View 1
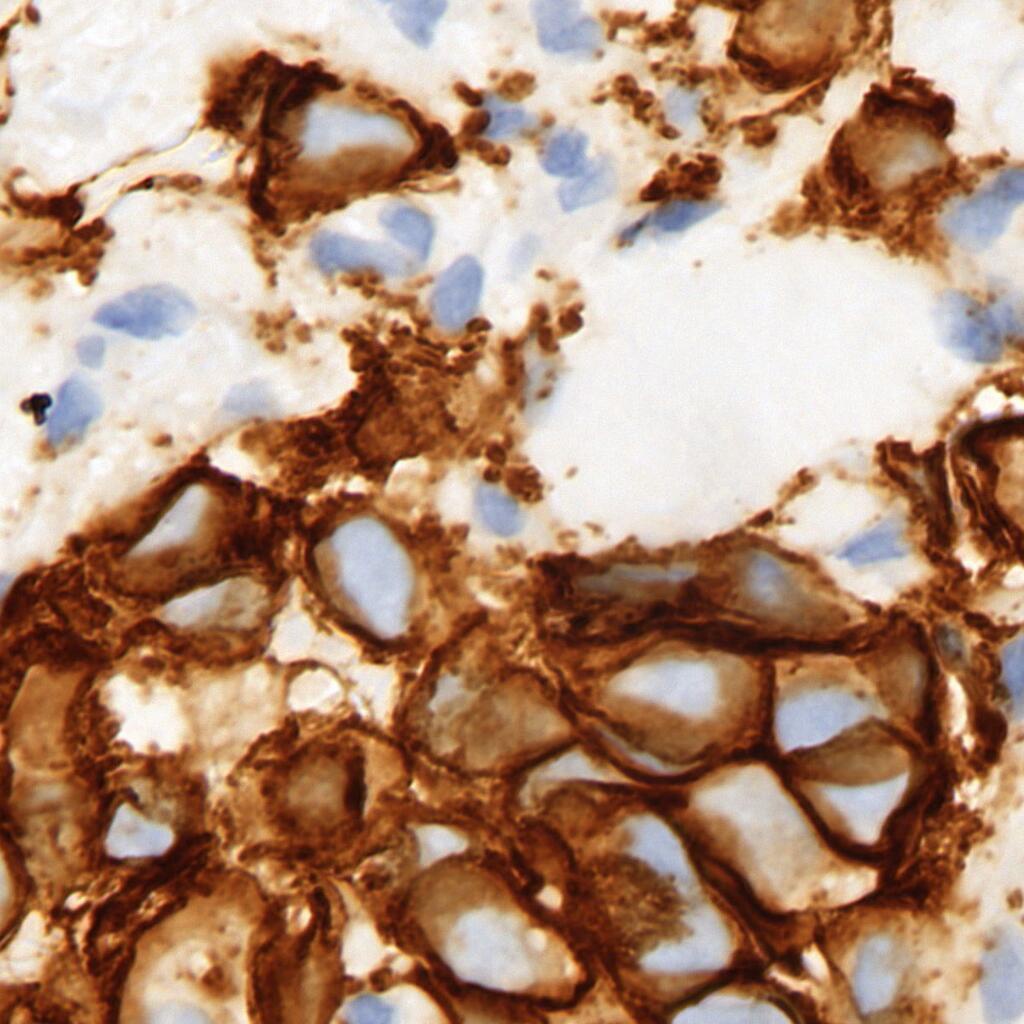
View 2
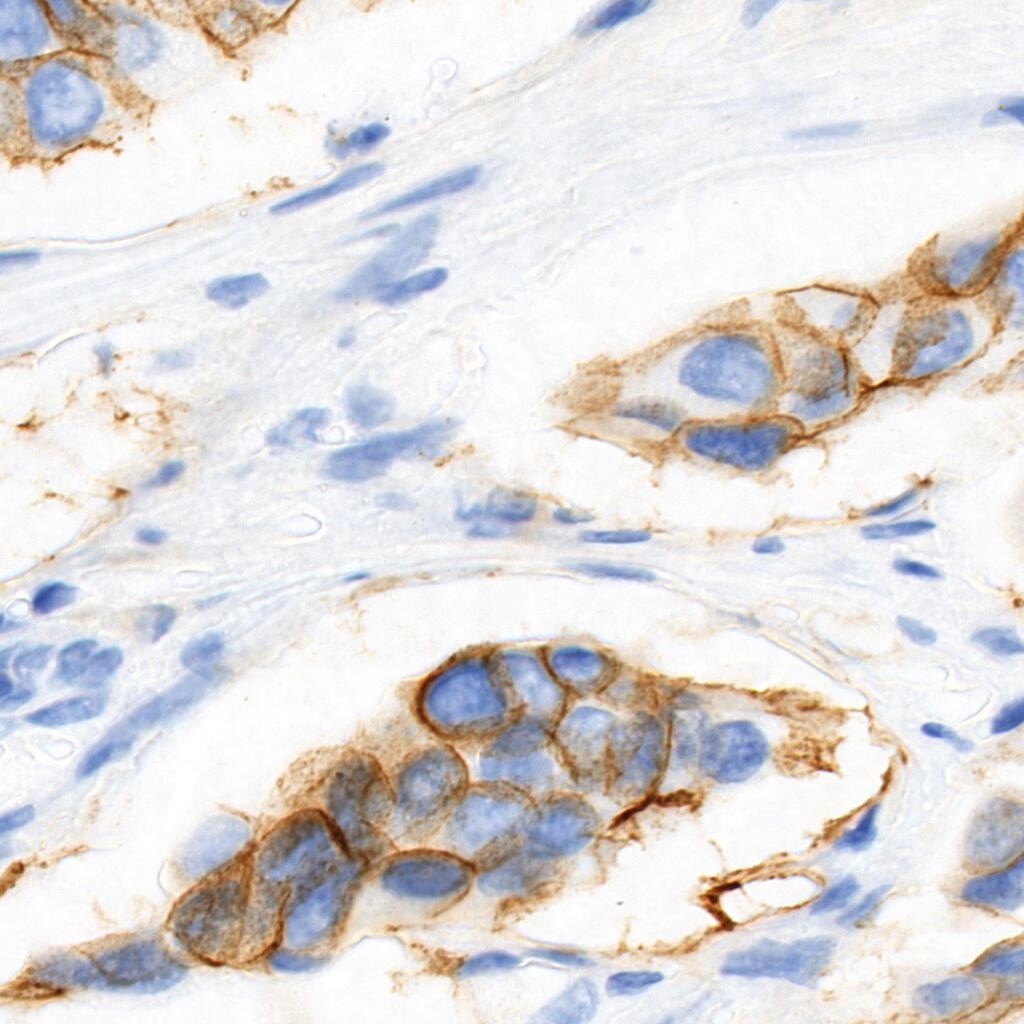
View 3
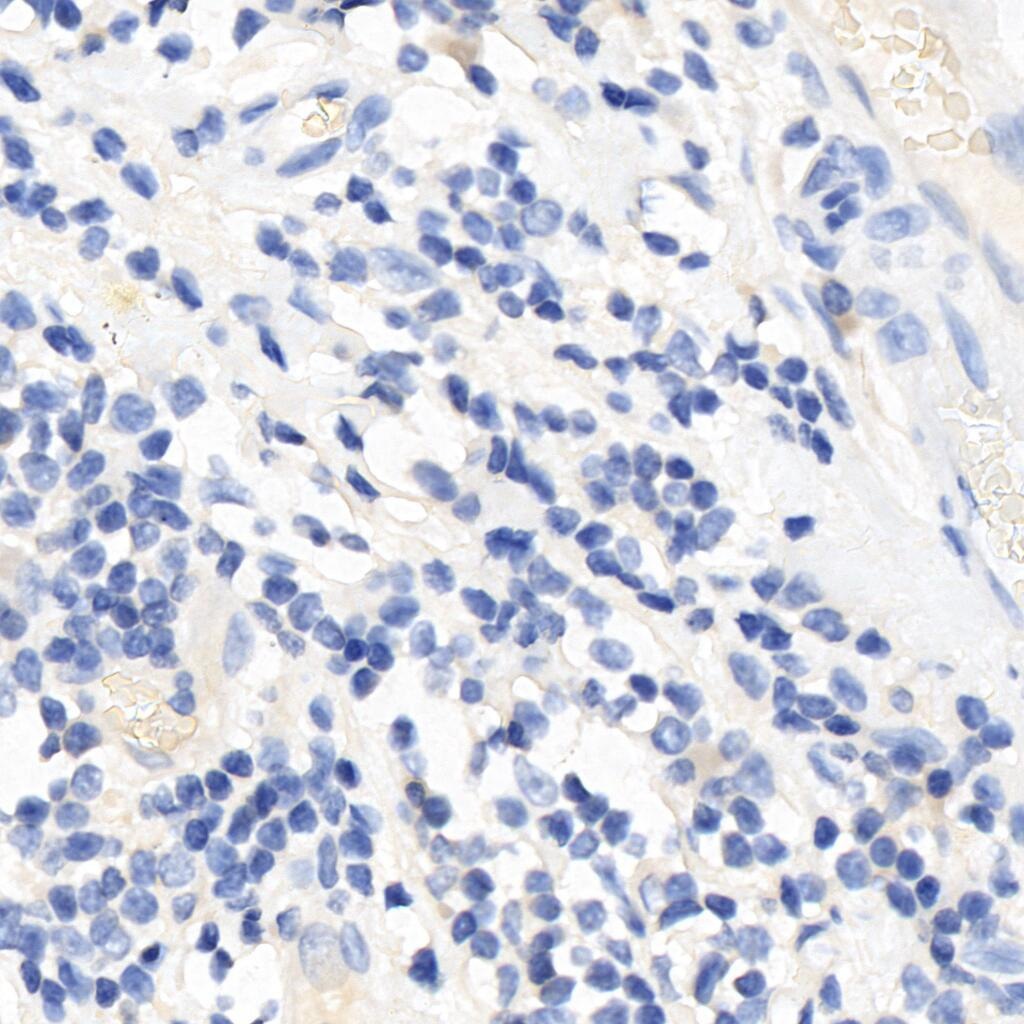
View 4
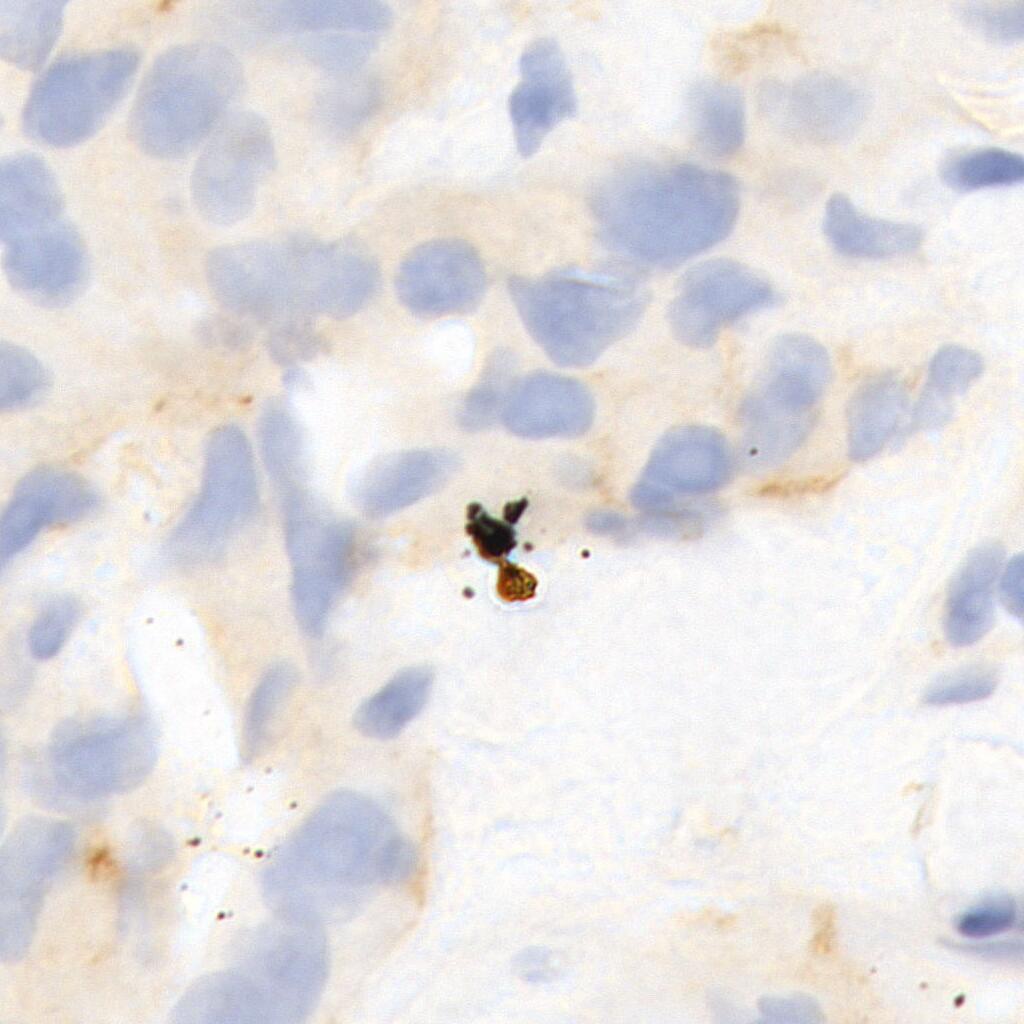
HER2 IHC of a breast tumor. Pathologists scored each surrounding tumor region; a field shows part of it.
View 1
Region's HER2 IHC score: 3+, positive. This score means strong, complete circumferential membrane staining in more than 10% of tumor cells.
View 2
The region scores 2+, a score defined as weak to moderate circumferential membrane staining in over 10% of tumor cells. The result is equivocal.
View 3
IHC score of the tumor region: 0, negative.
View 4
Region's HER2 IHC score: 1+, negative. This score means faint or weak, incomplete membrane staining.